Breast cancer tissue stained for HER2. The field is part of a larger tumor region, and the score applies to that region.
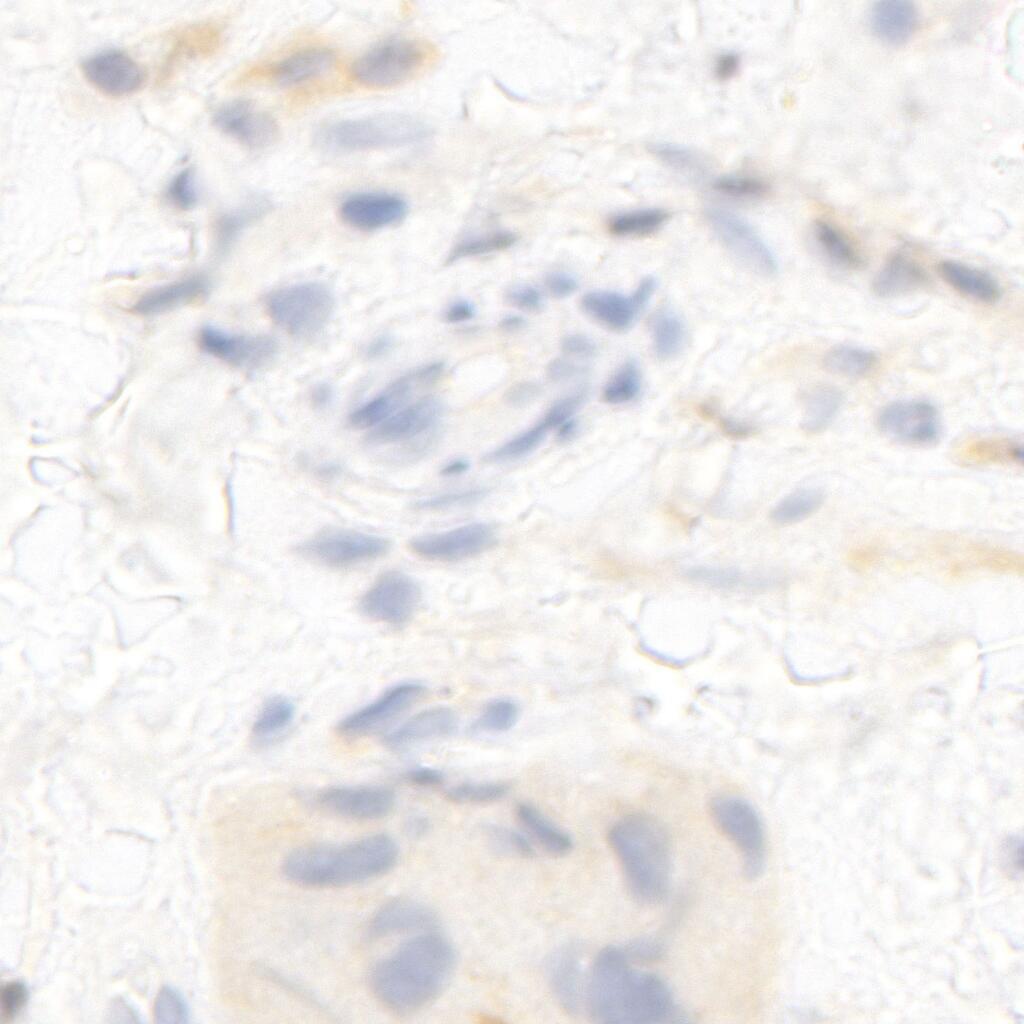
The region scores 0, which is negative.